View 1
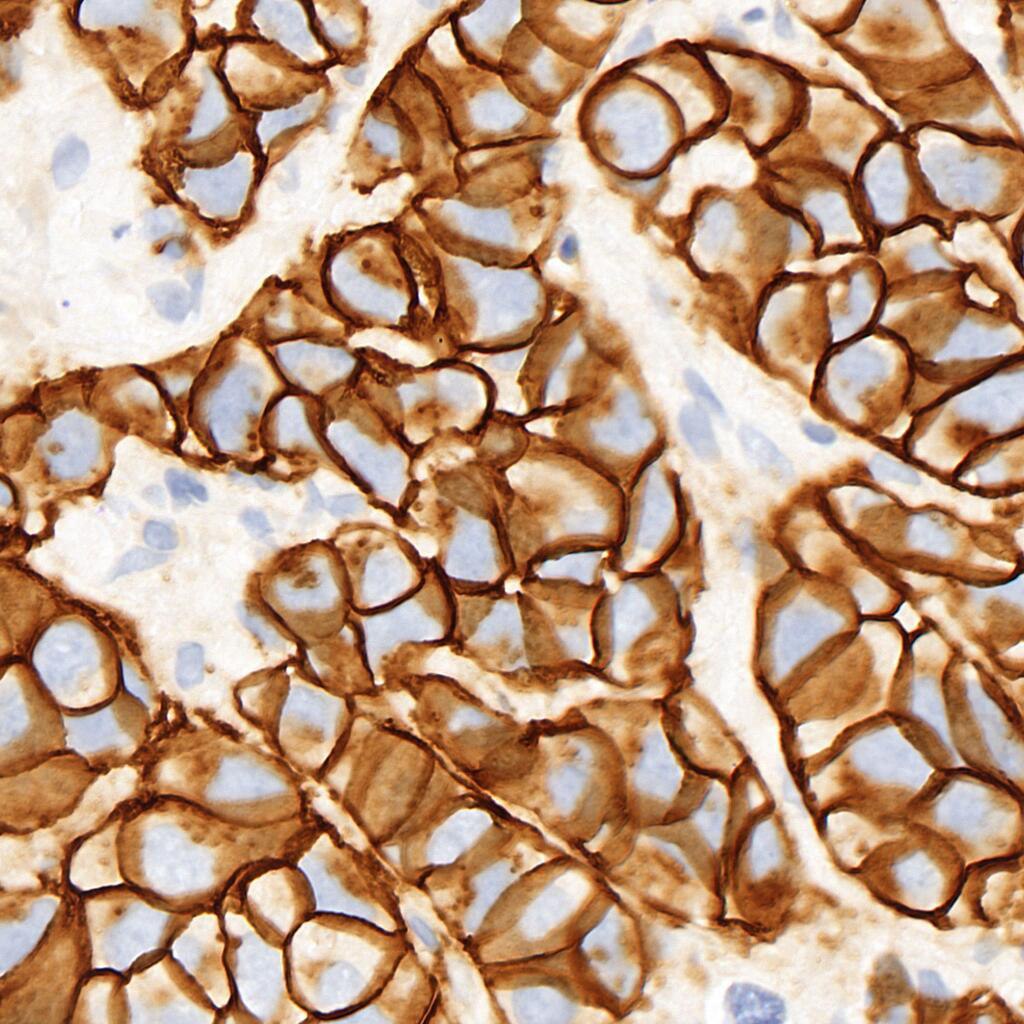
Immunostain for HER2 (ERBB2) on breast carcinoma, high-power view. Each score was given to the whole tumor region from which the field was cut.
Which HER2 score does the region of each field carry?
The region scores 3+, which is positive.
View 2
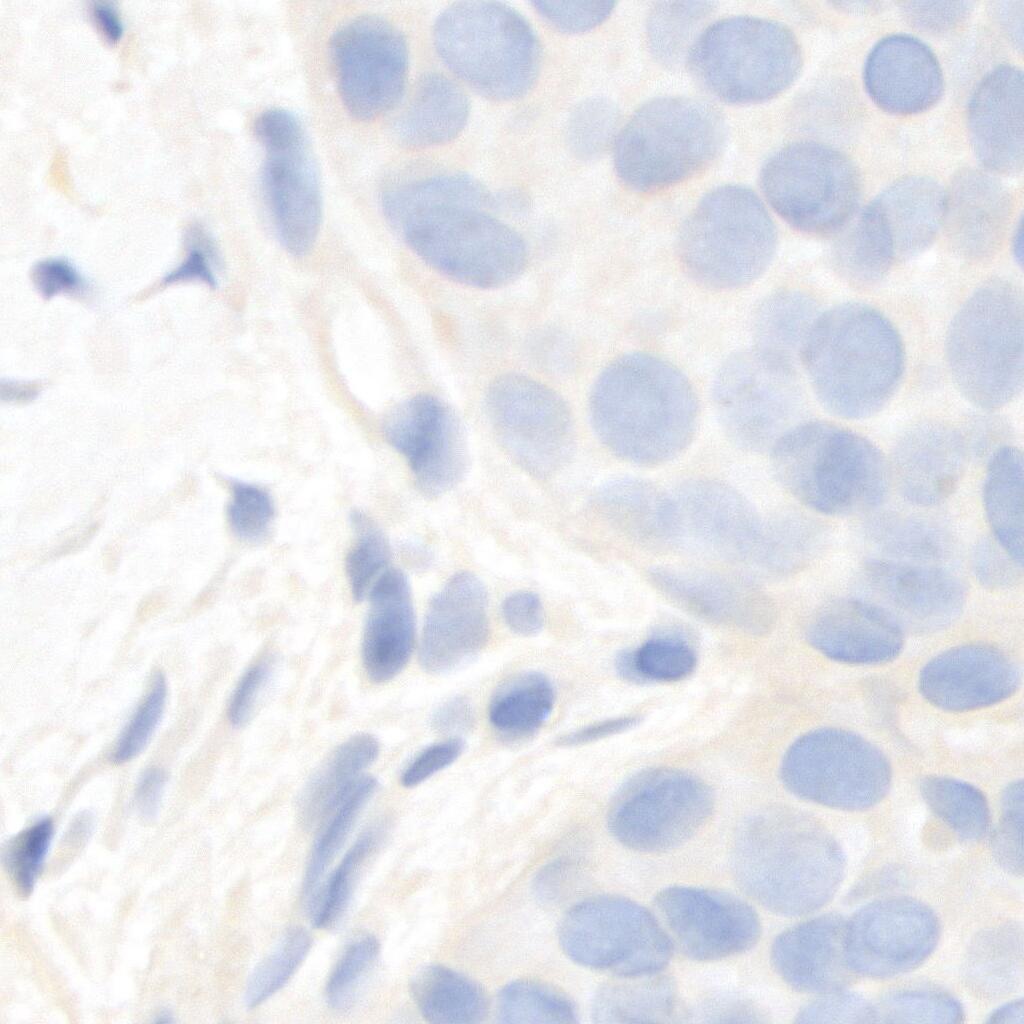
The region is negative for HER2 by immunohistochemistry (score 0).